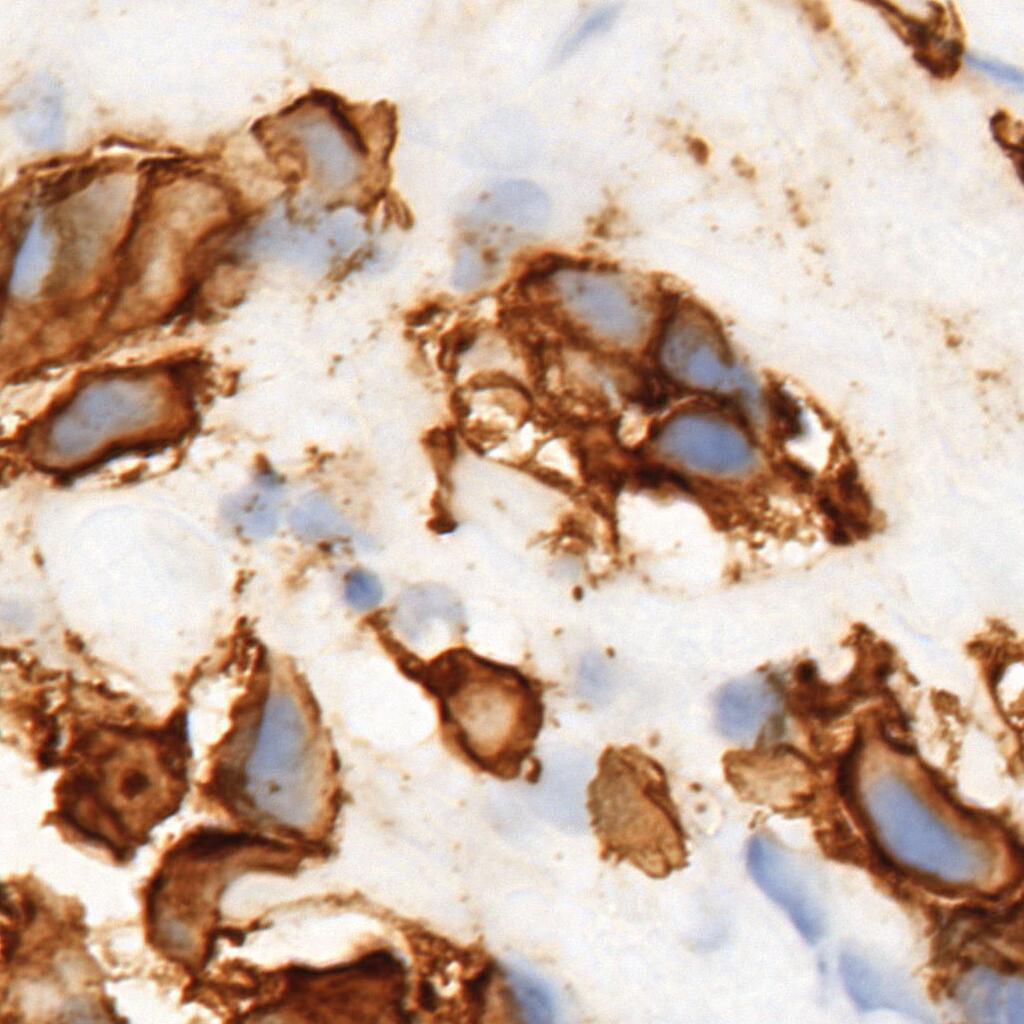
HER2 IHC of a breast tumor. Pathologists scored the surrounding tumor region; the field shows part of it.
The region scores 3+, a score defined as intense, complete circumferential membrane staining in over 10% of tumor cells. The result is positive.